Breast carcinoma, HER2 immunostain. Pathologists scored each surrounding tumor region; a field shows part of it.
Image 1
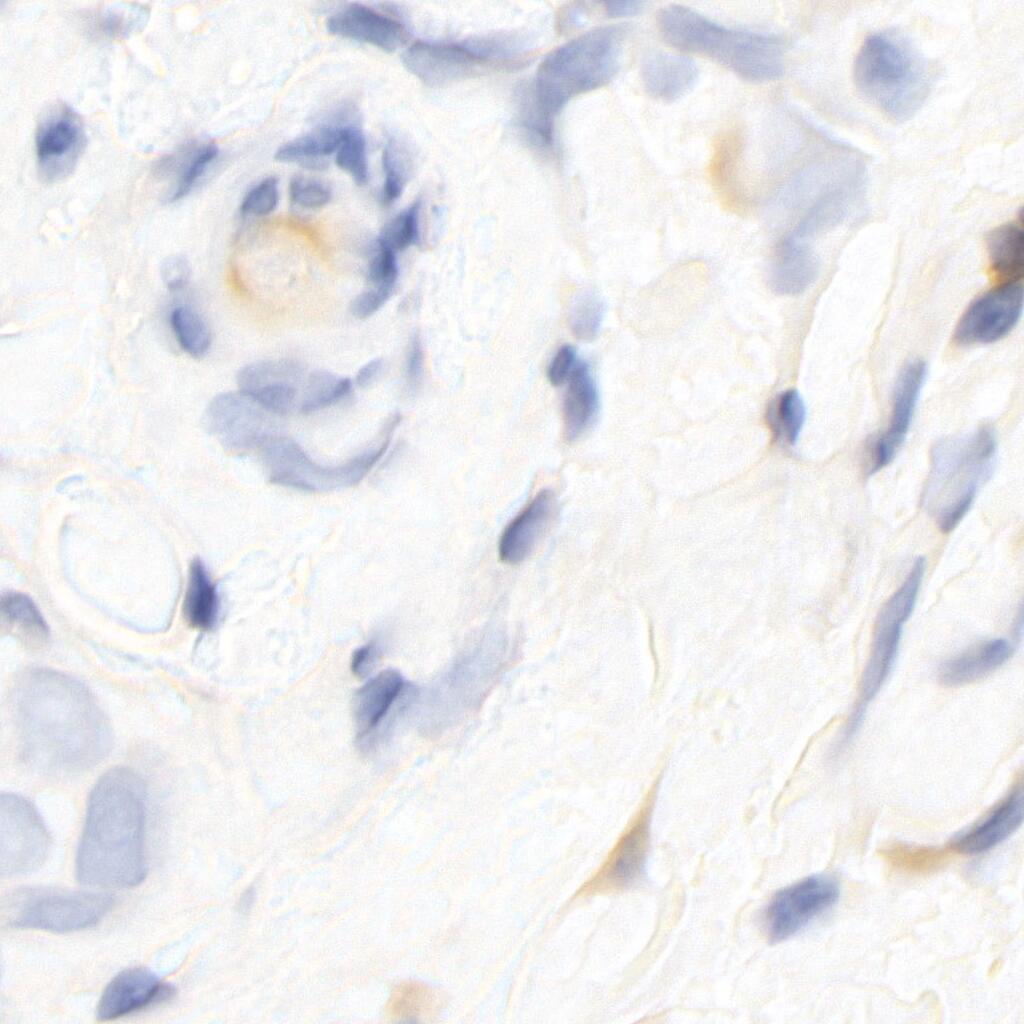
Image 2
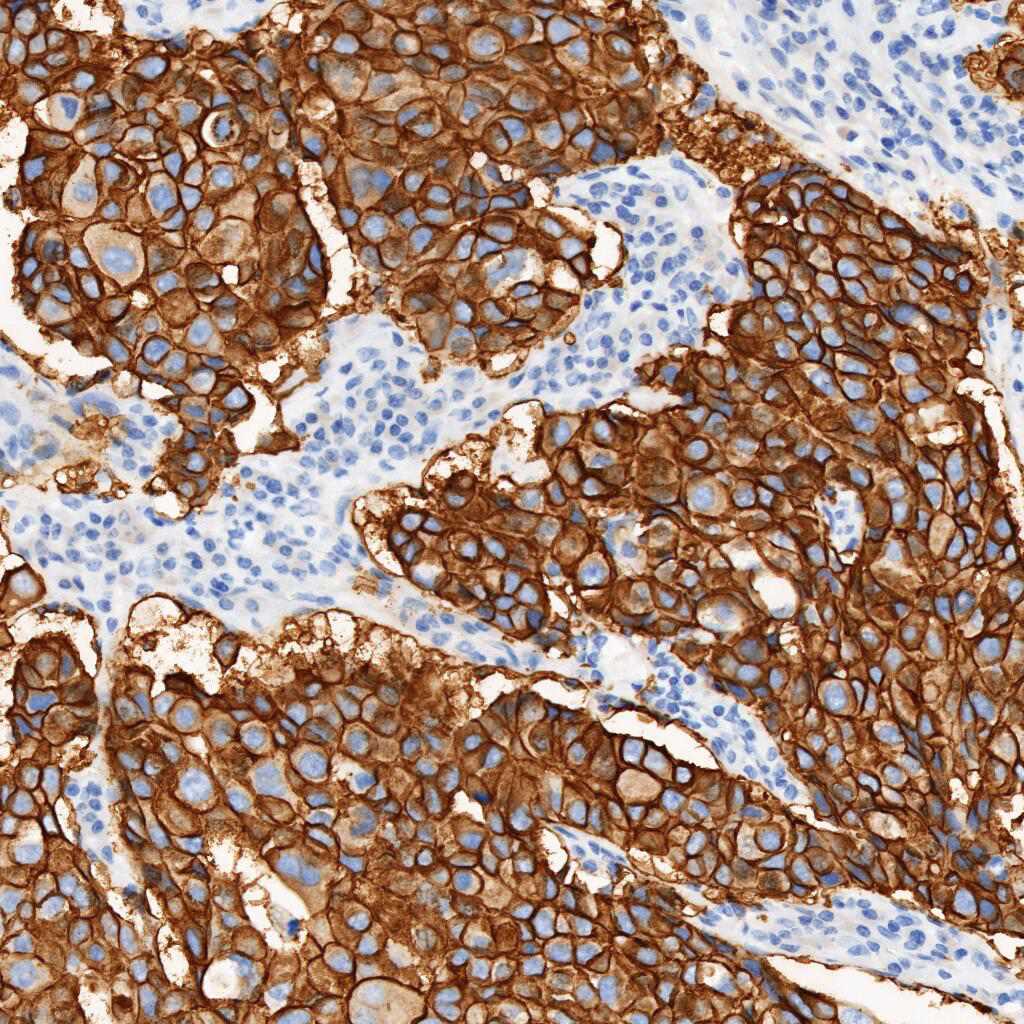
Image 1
{"region_her2_score": "0", "interpretation": "negative"}
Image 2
{"region_her2_ihc_score": "3+", "interpretation": "positive"}